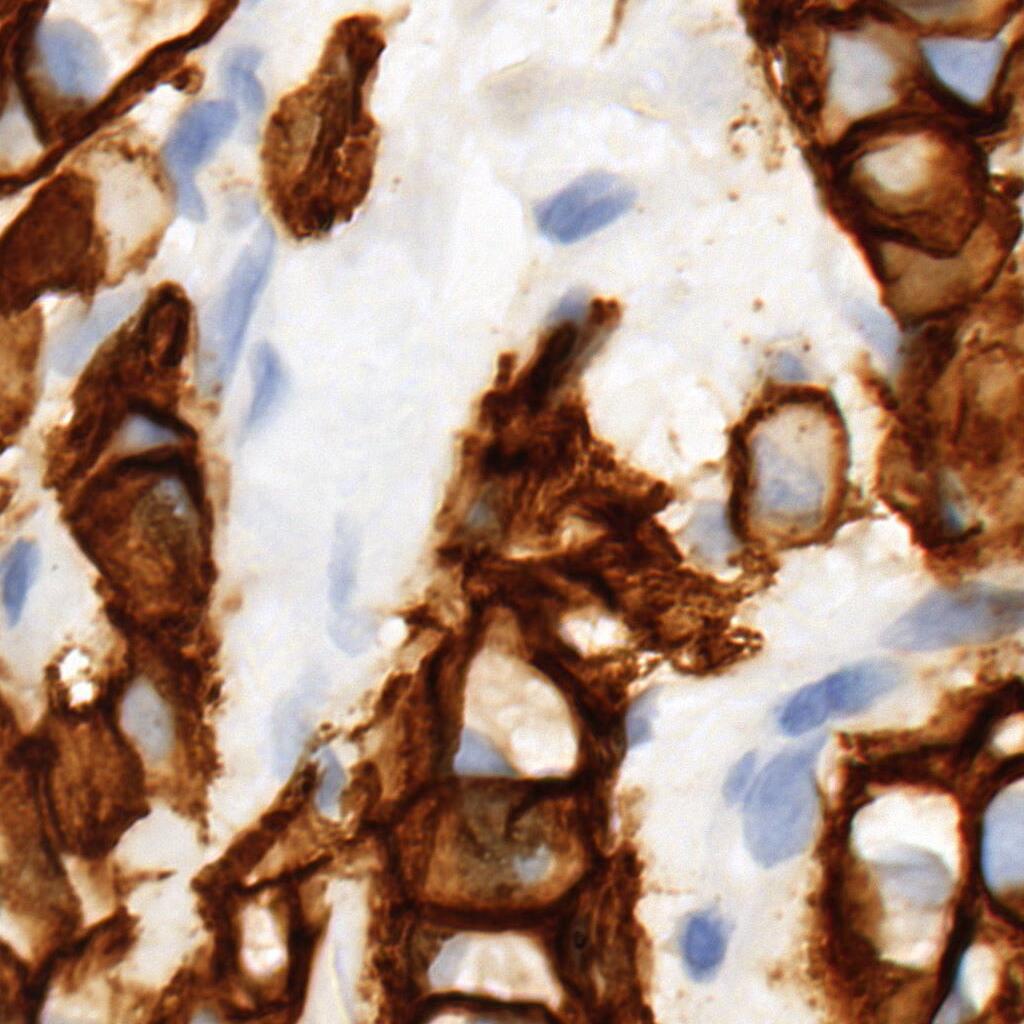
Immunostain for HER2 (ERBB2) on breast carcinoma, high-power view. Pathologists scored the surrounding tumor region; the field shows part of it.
Region's HER2 IHC score: 3+
Interpretation: positive